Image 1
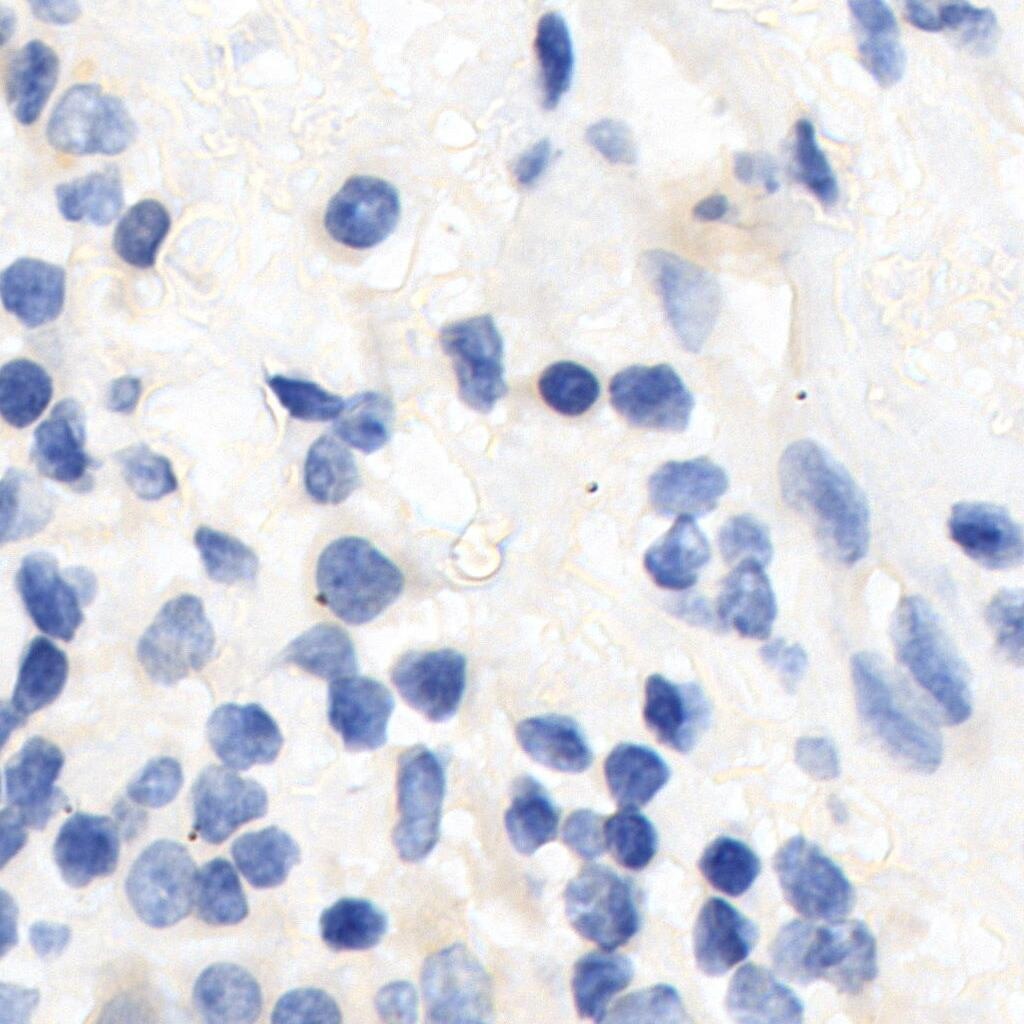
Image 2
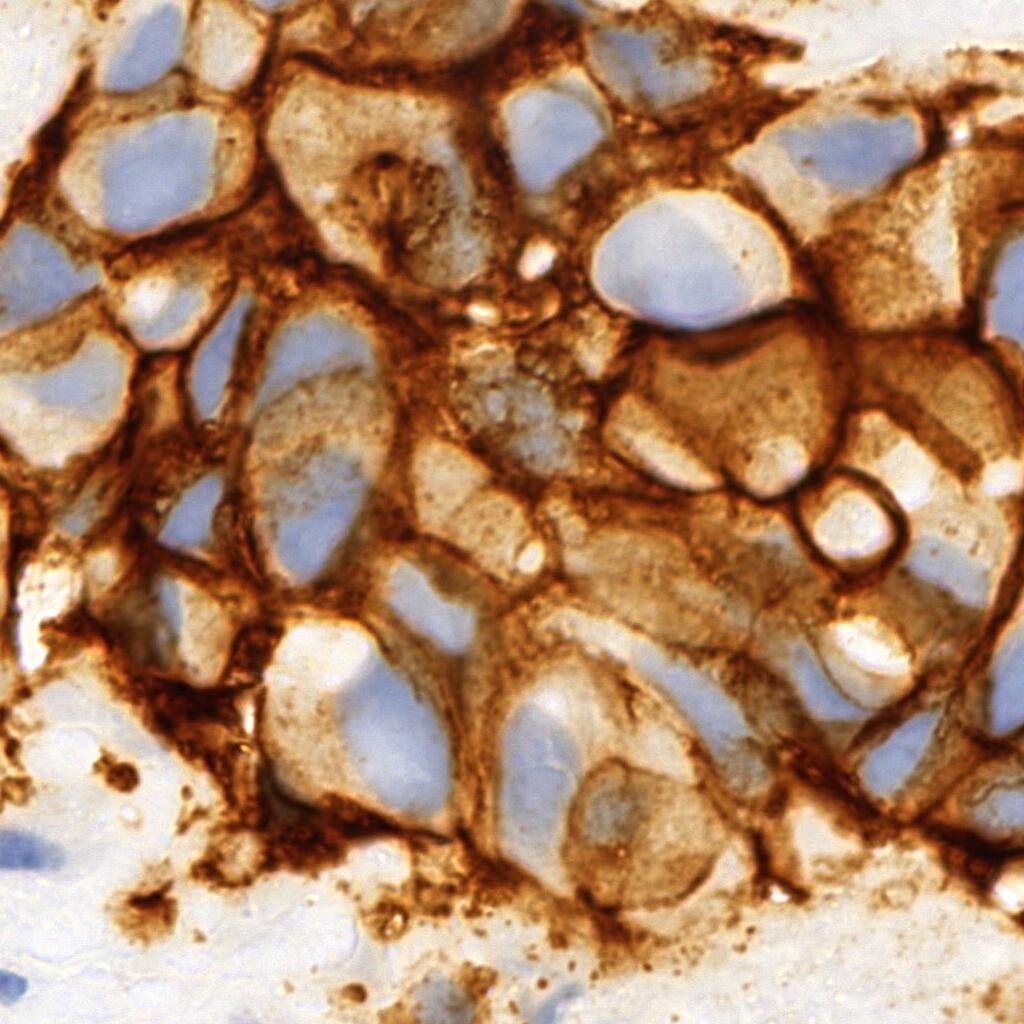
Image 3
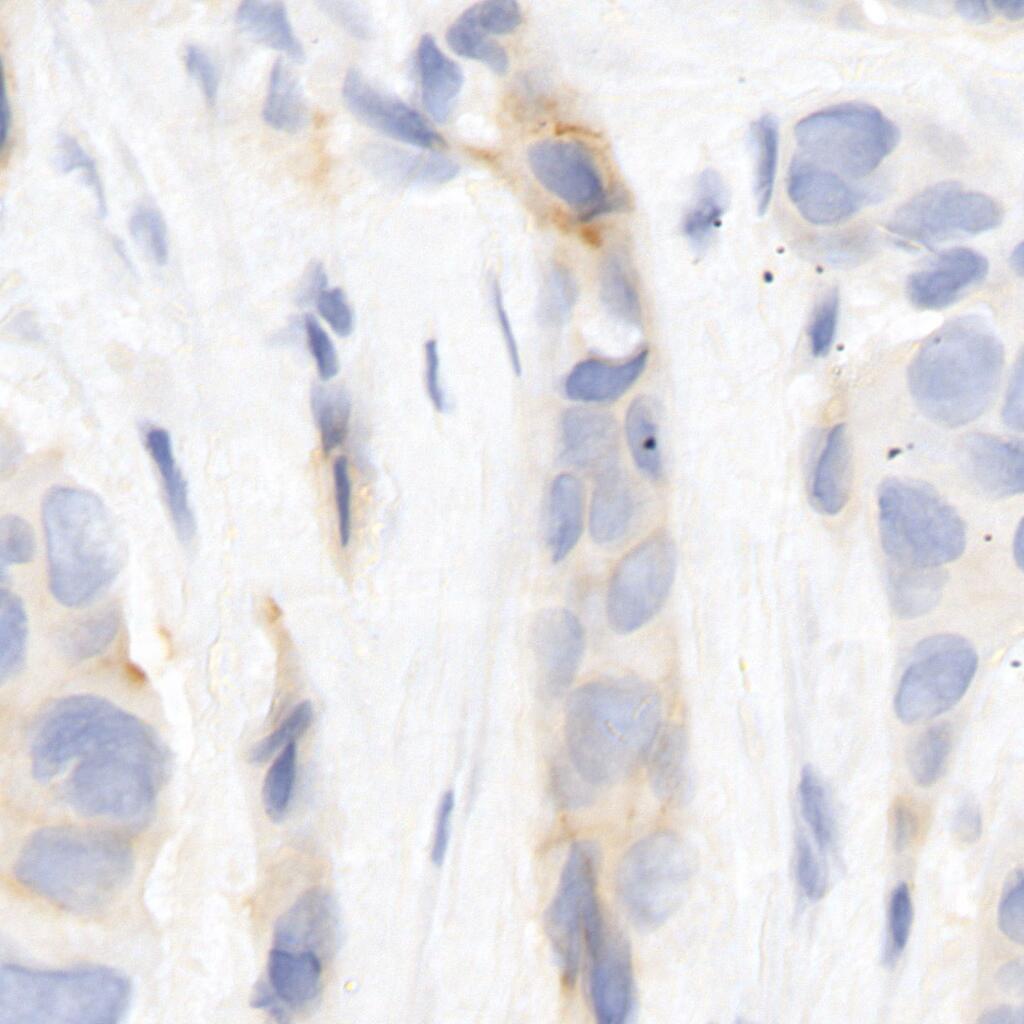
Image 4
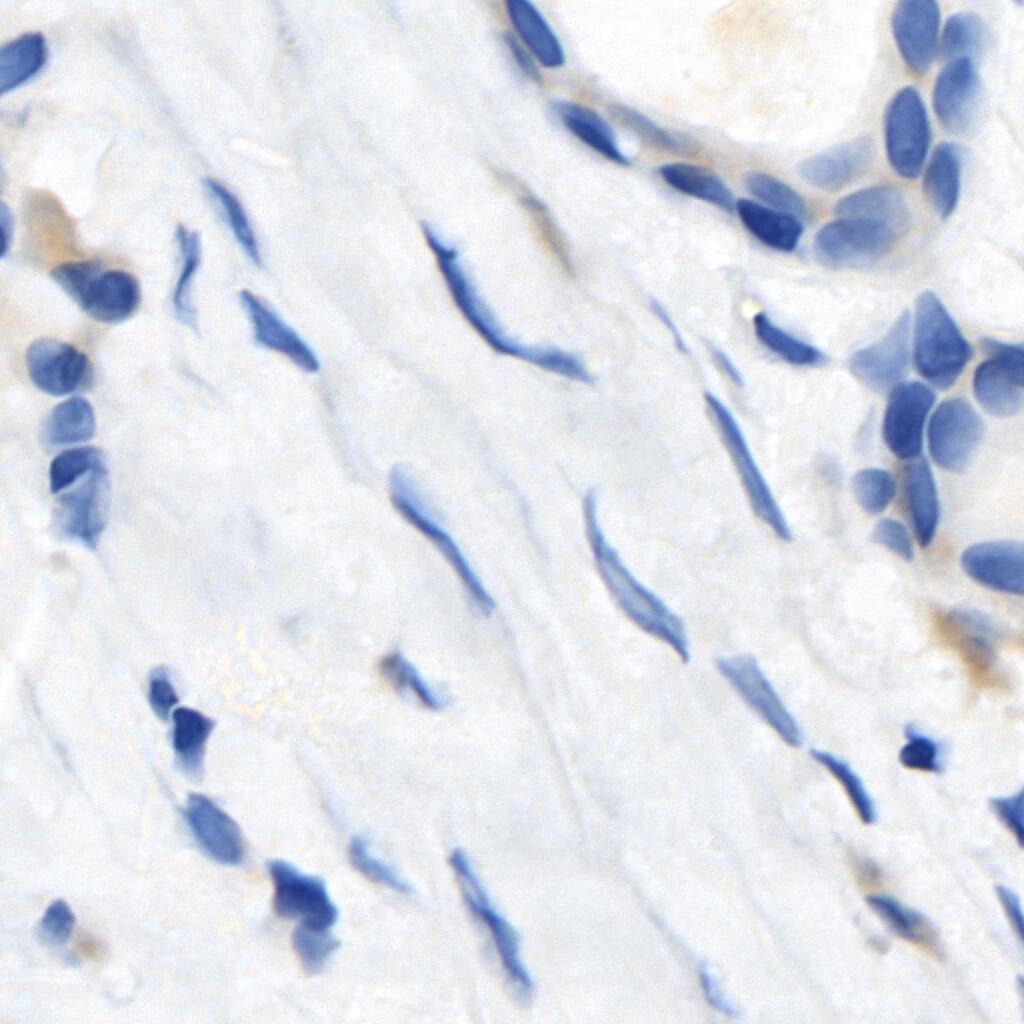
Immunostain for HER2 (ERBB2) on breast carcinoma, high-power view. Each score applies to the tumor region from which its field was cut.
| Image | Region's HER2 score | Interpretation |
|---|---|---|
| 1 | 0 | negative |
| 2 | 3+ | positive |
| 3 | 1+ | negative |
| 4 | 0 | negative |